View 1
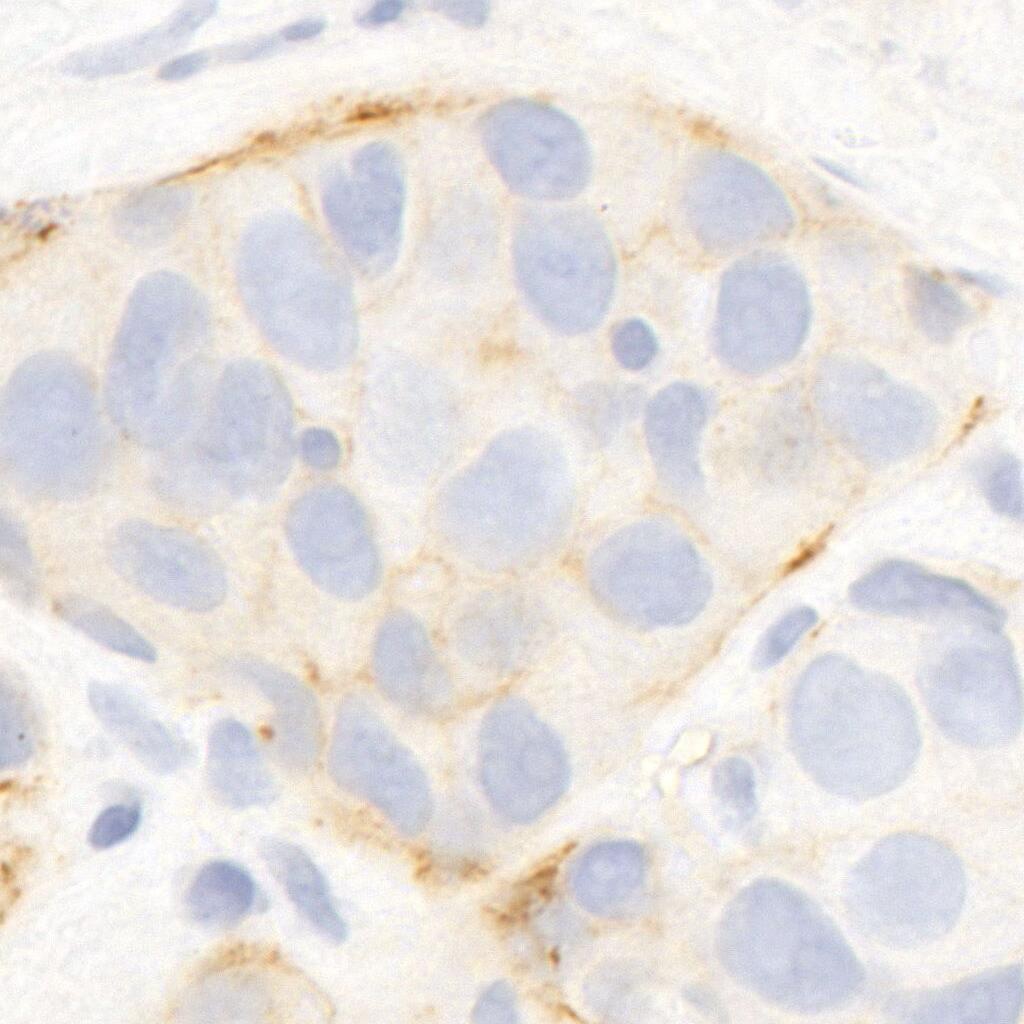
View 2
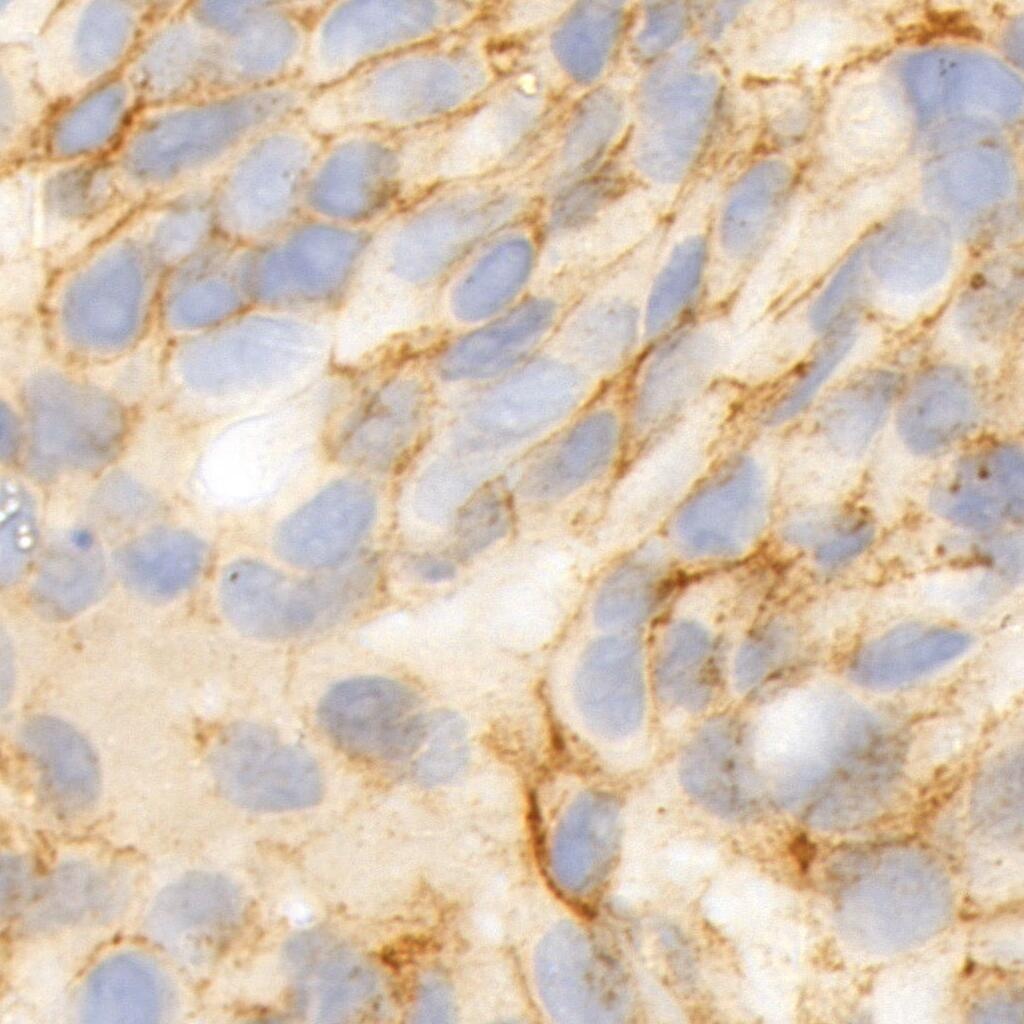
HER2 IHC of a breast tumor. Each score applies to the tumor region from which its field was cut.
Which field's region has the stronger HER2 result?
The region of View 2 (2+) scores higher than the region of View 1 (1+).
View 1: negative.
View 2: equivocal.